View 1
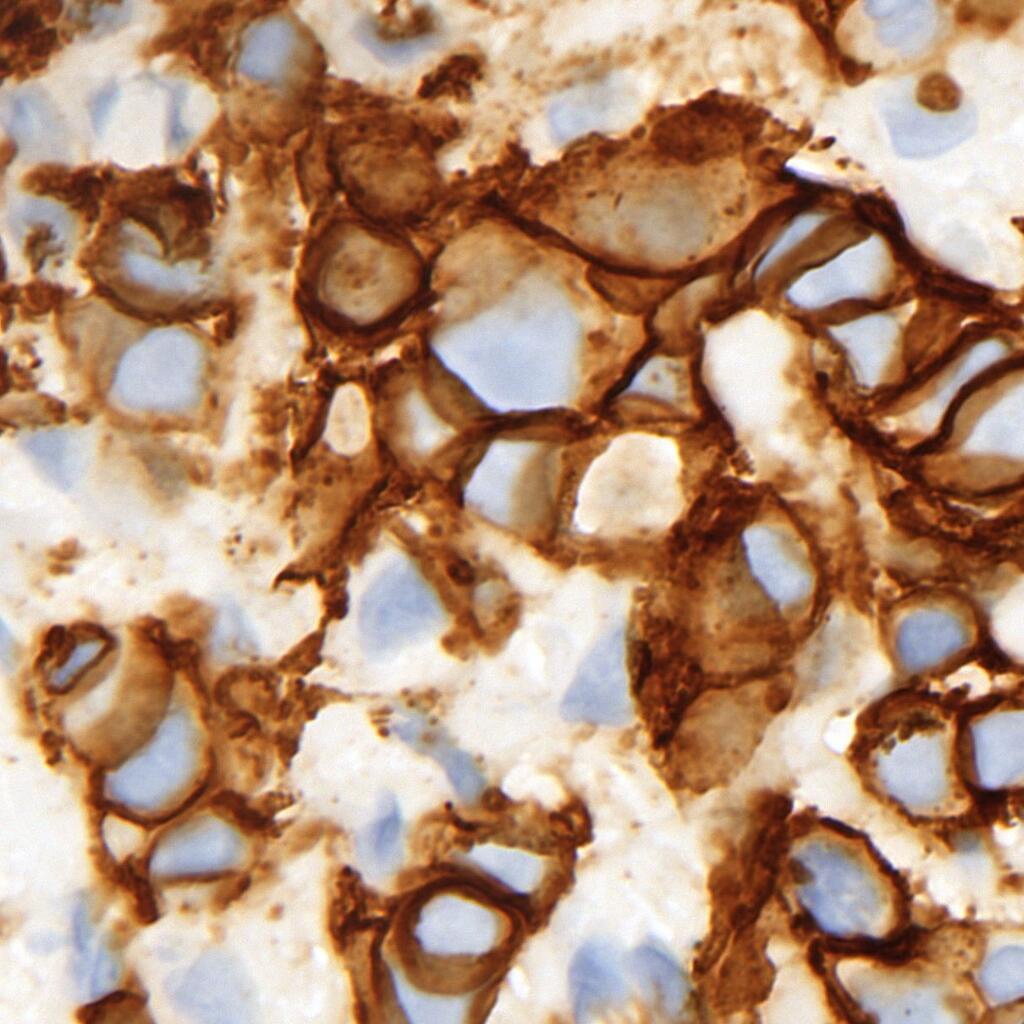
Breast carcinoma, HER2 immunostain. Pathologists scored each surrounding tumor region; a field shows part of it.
IHC score of the tumor region: 3+, positive. This score means intense, complete circumferential membrane staining in over 10% of tumor cells. A patient's HER2 score is read over the whole tumor, not one field.
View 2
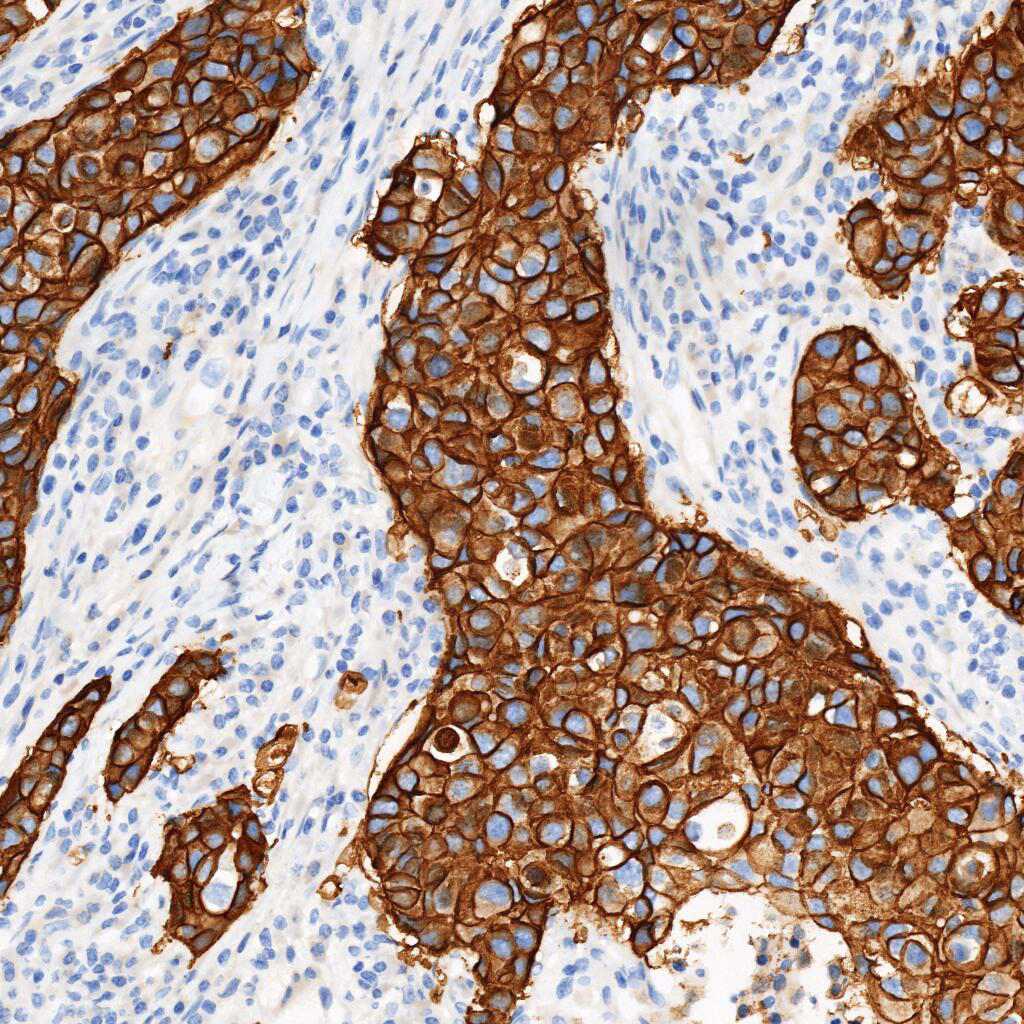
IHC score of the tumor region: 3+ (positive).
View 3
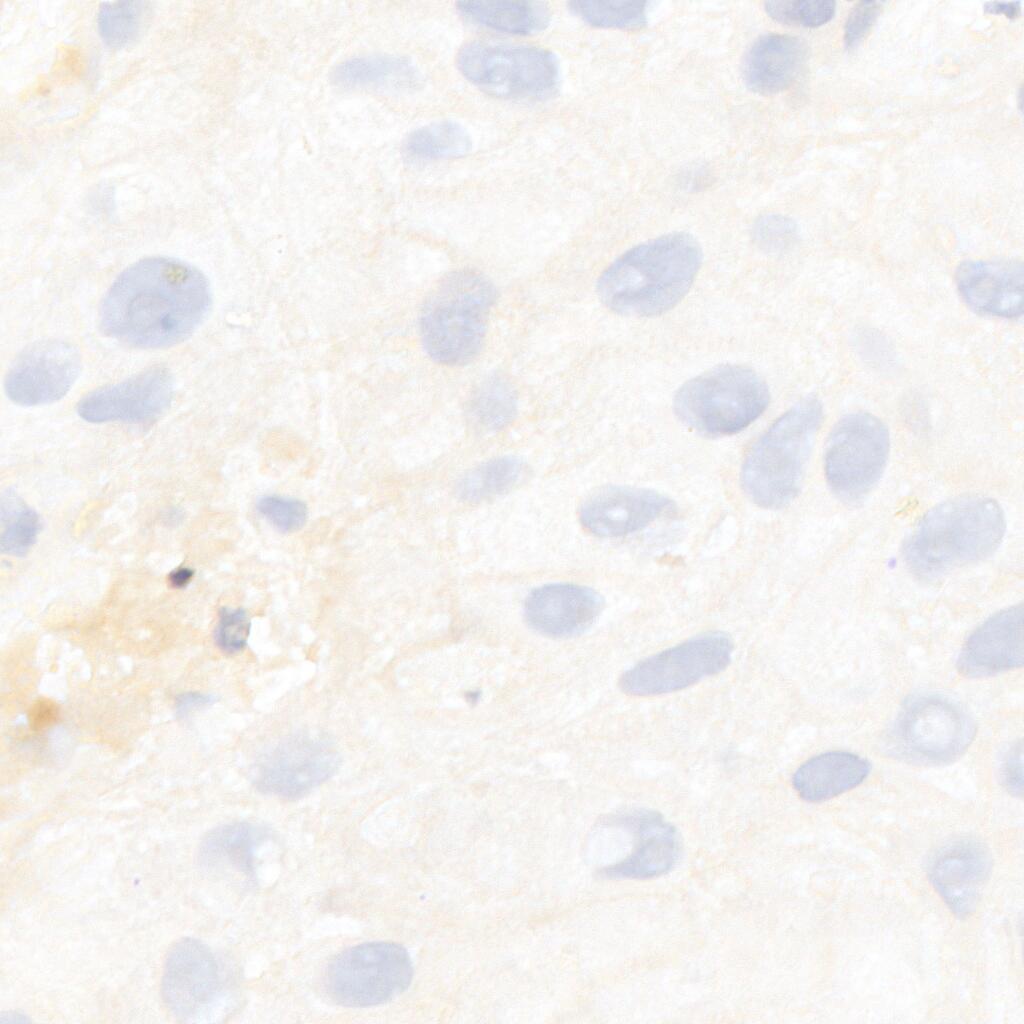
The region scores 0, which is negative.
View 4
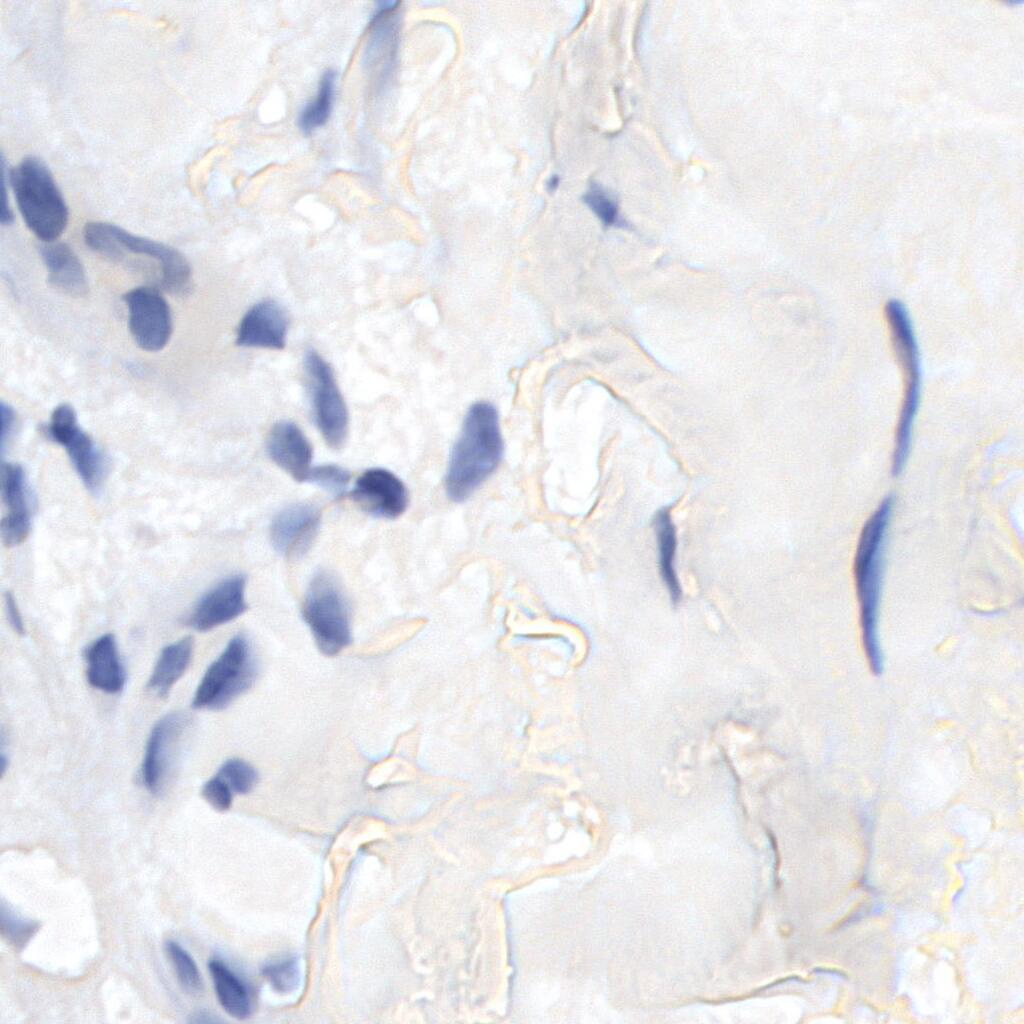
IHC score of the tumor region: 0, negative.